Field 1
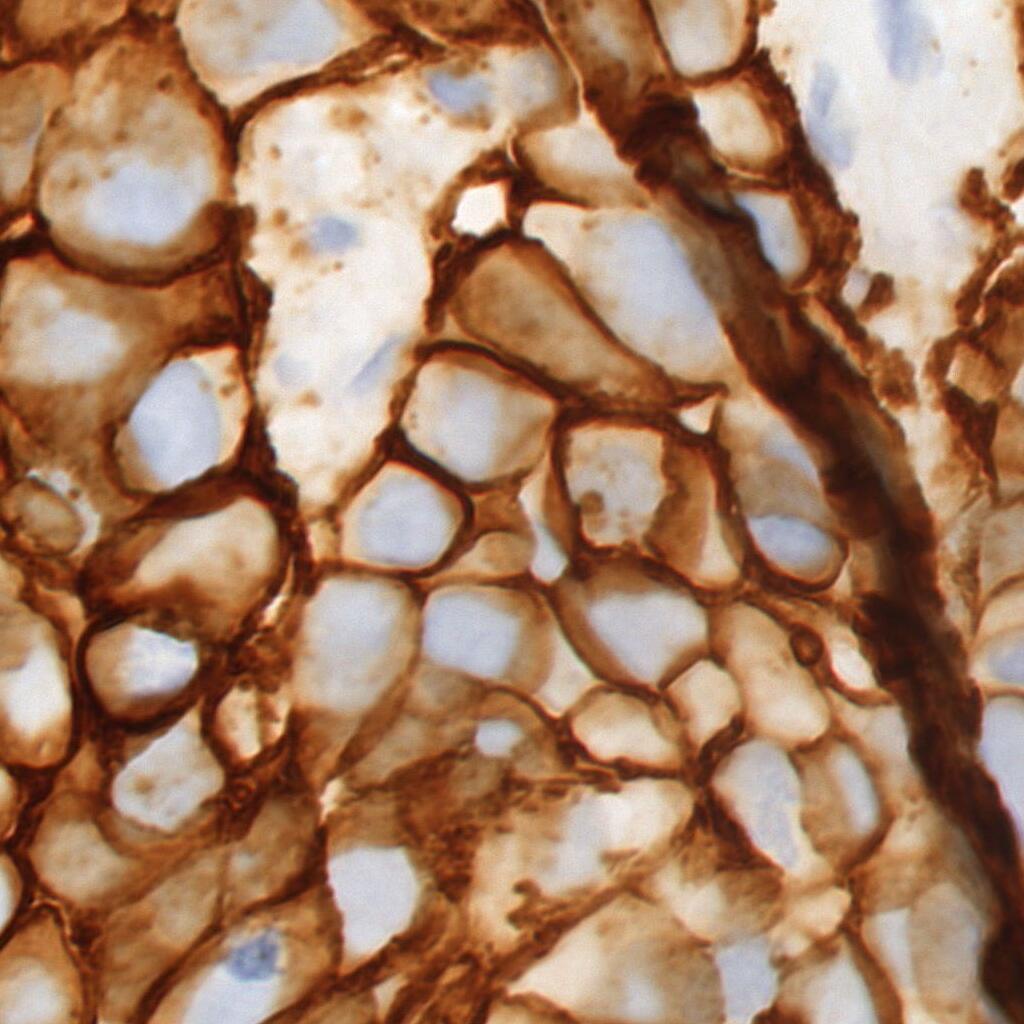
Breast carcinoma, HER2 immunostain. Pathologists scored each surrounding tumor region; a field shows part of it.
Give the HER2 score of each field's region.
IHC score of the tumor region: 3+ (positive). A patient's HER2 score is read over the whole tumor, not one field.
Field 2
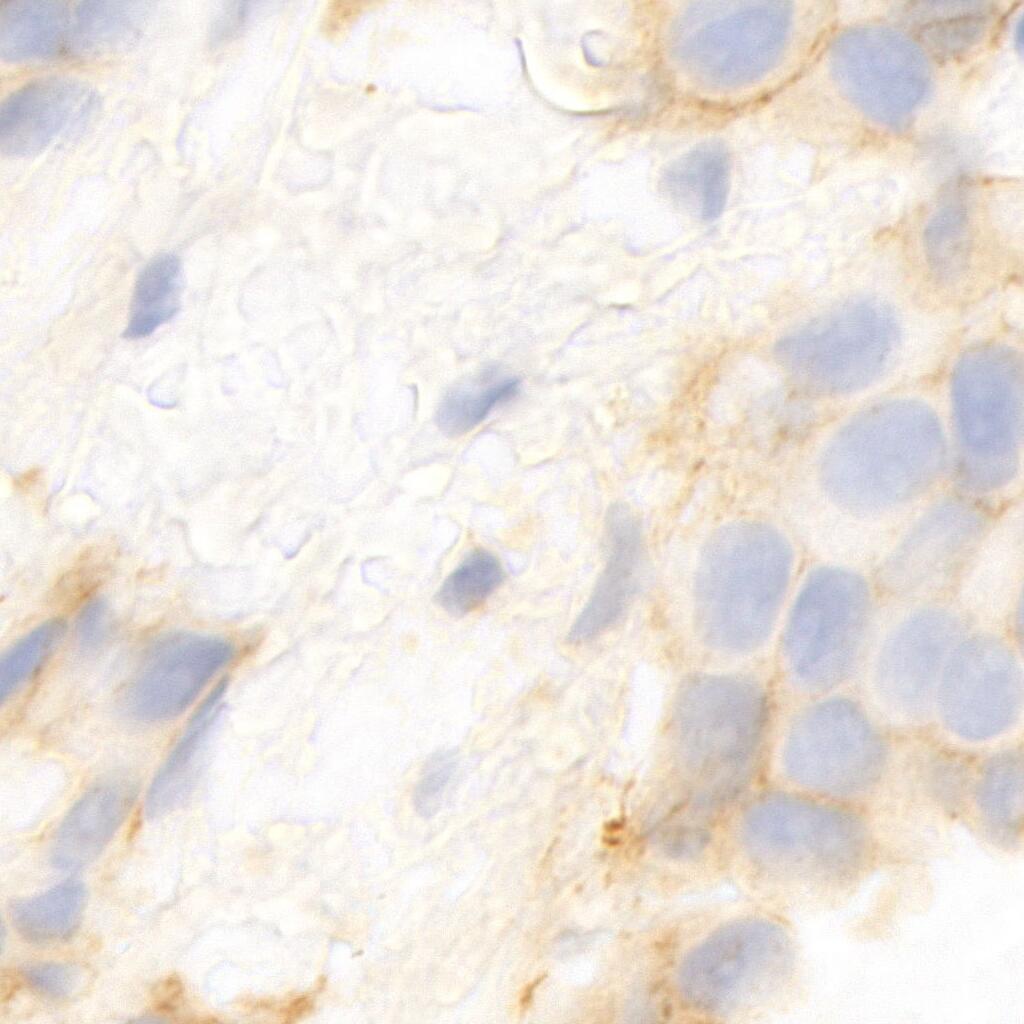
HER2 score of the region: 1+ (negative).